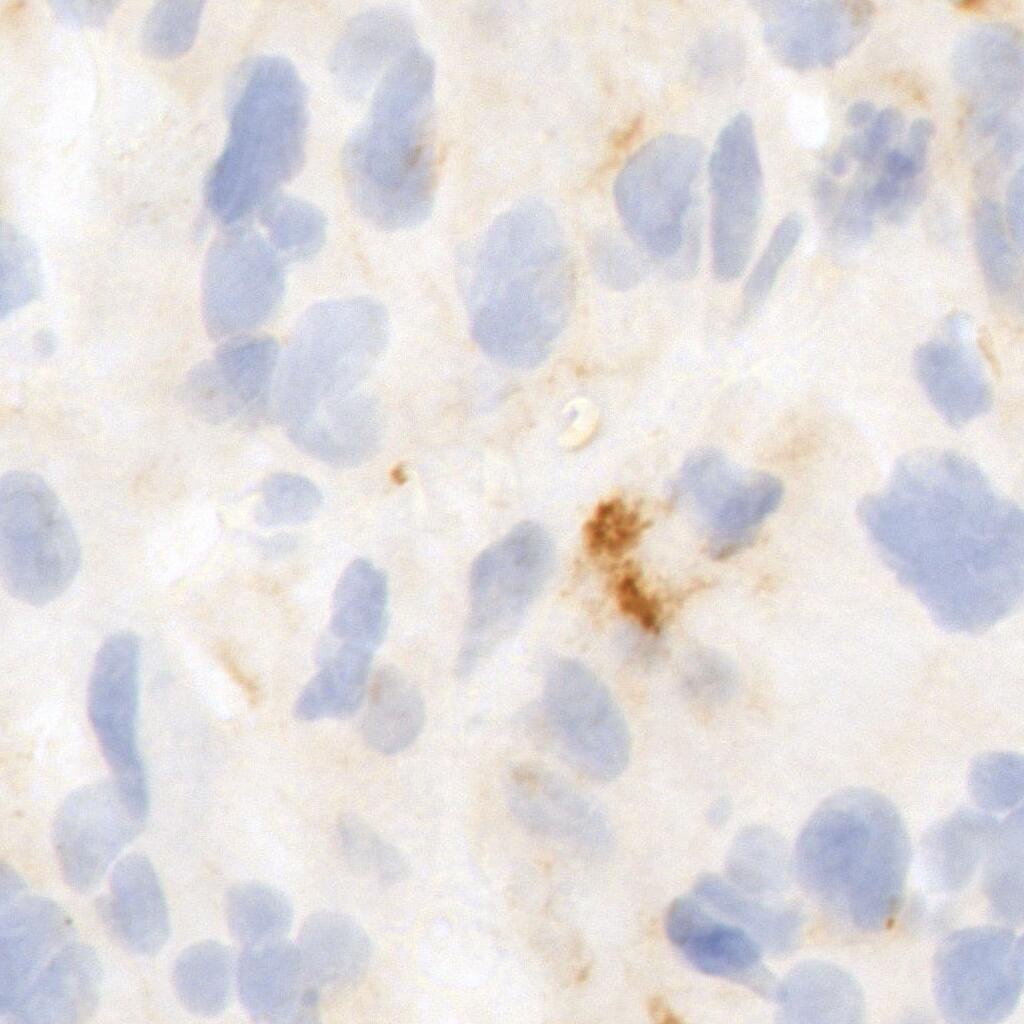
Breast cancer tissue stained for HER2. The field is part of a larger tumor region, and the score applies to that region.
The region scores 1+, which is negative.